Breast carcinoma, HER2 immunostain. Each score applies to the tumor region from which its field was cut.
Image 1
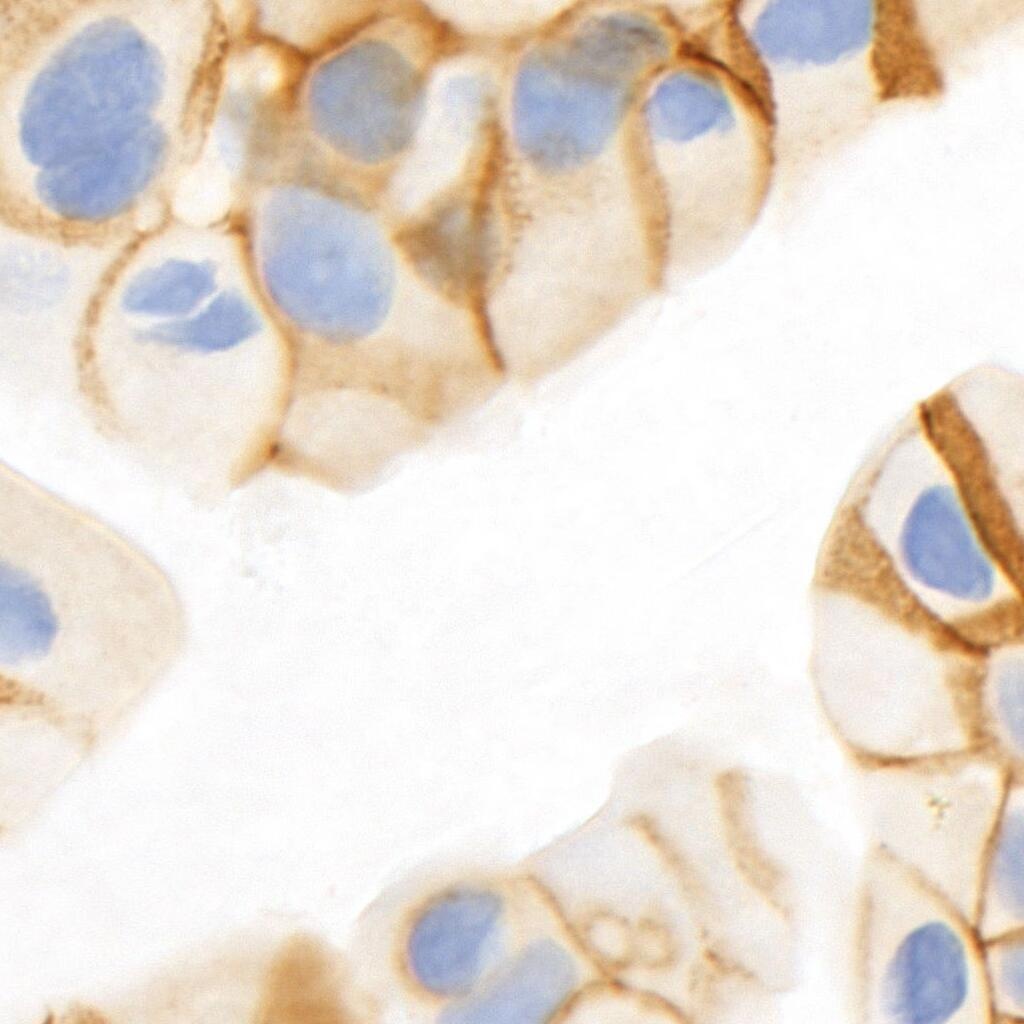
{"region_her2_score": "2+", "interpretation": "equivocal"}
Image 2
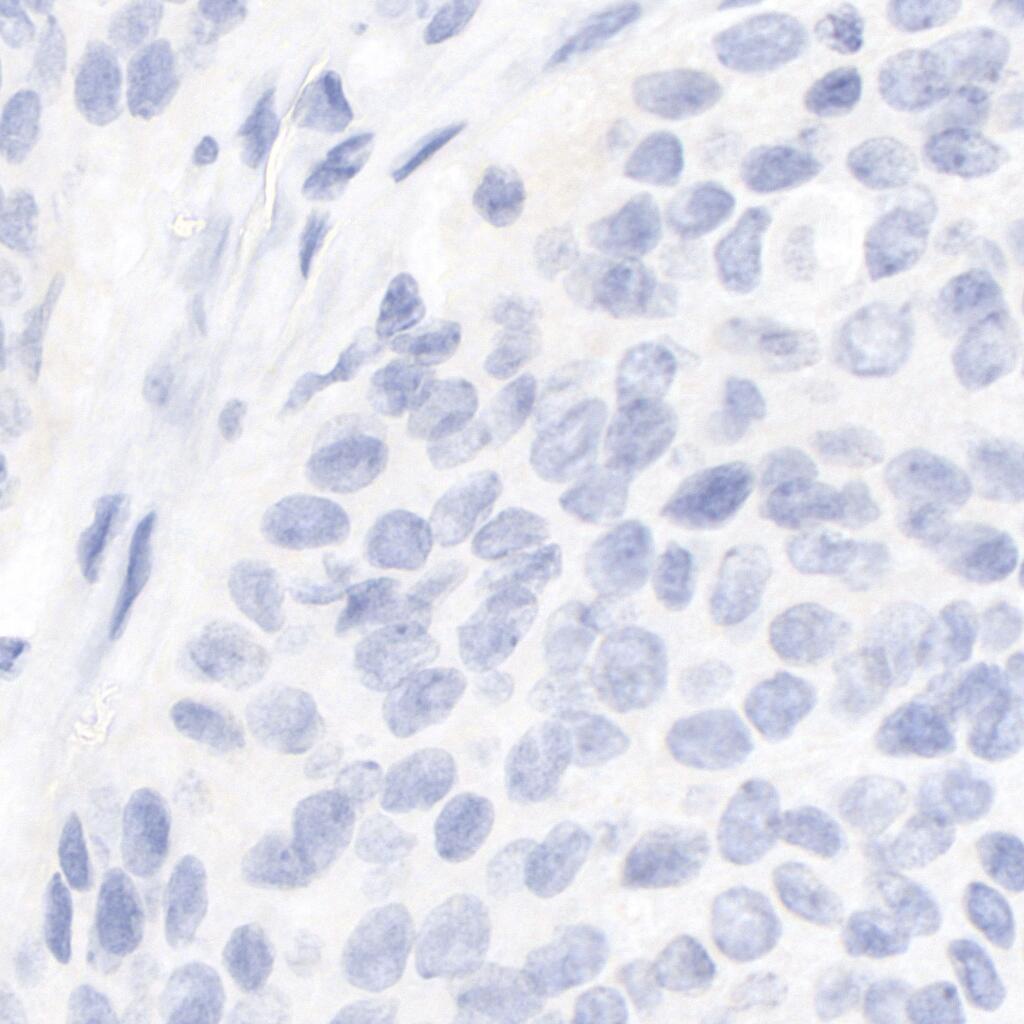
{"region_her2_ihc_score": "0", "interpretation": "negative"}